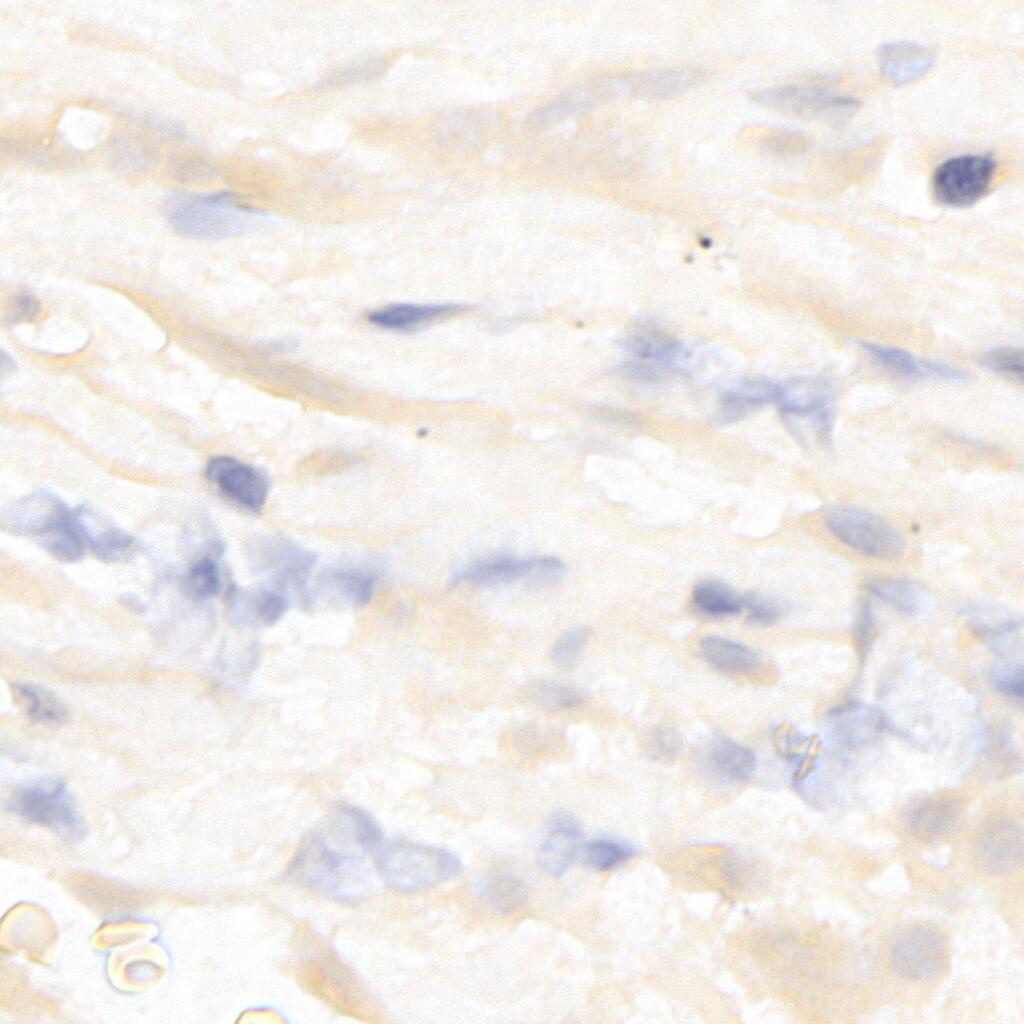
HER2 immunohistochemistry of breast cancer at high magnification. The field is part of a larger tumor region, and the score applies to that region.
The region scores 0, which is negative.